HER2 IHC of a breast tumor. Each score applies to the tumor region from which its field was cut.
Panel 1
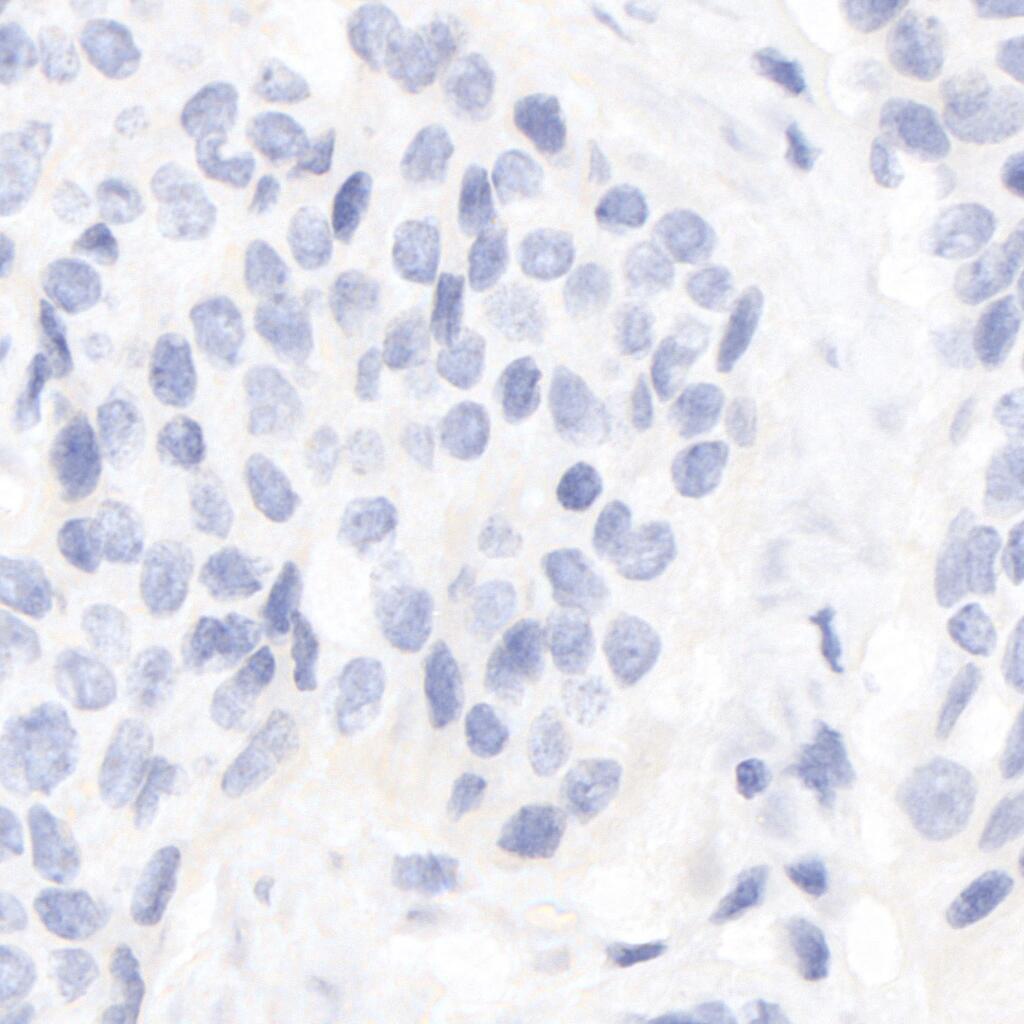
{"region_her2_score": "0", "interpretation": "negative"}
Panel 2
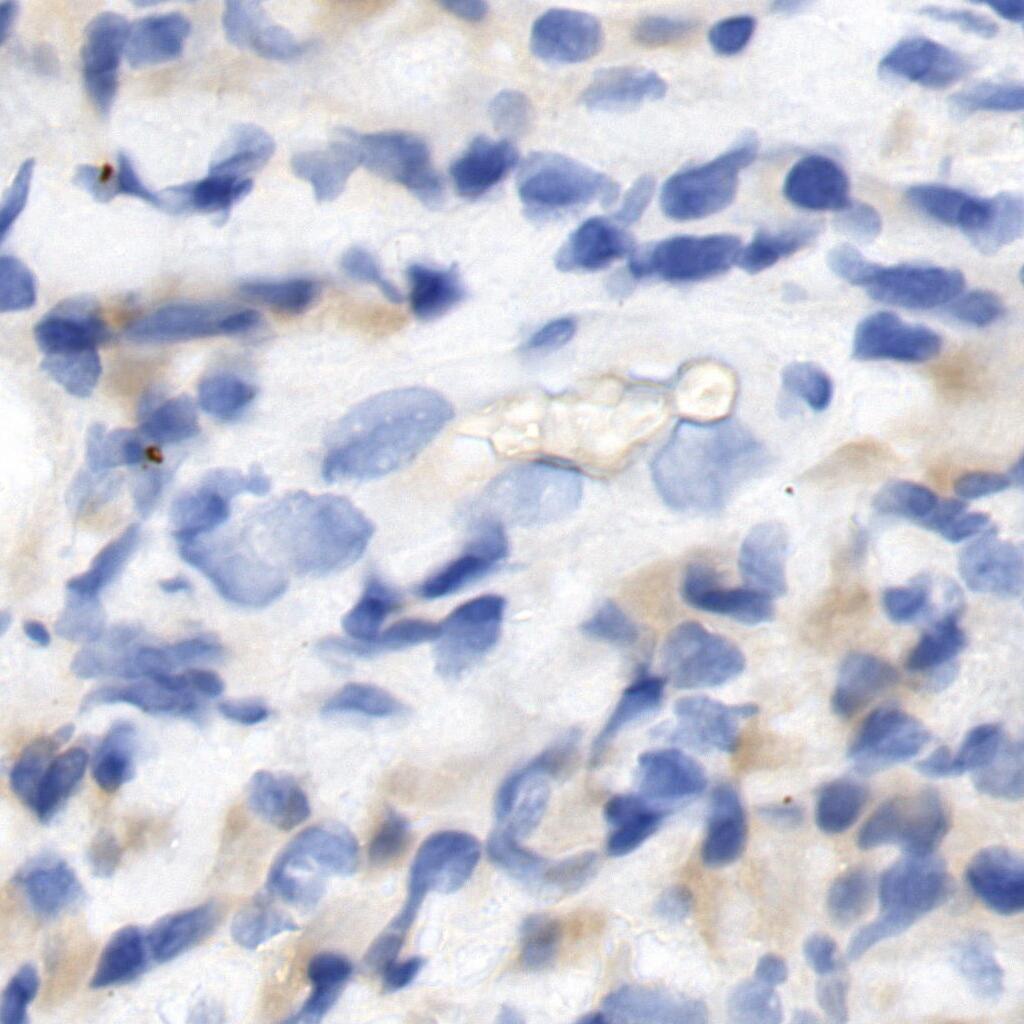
{"region_her2_score": "0", "interpretation": "negative"}